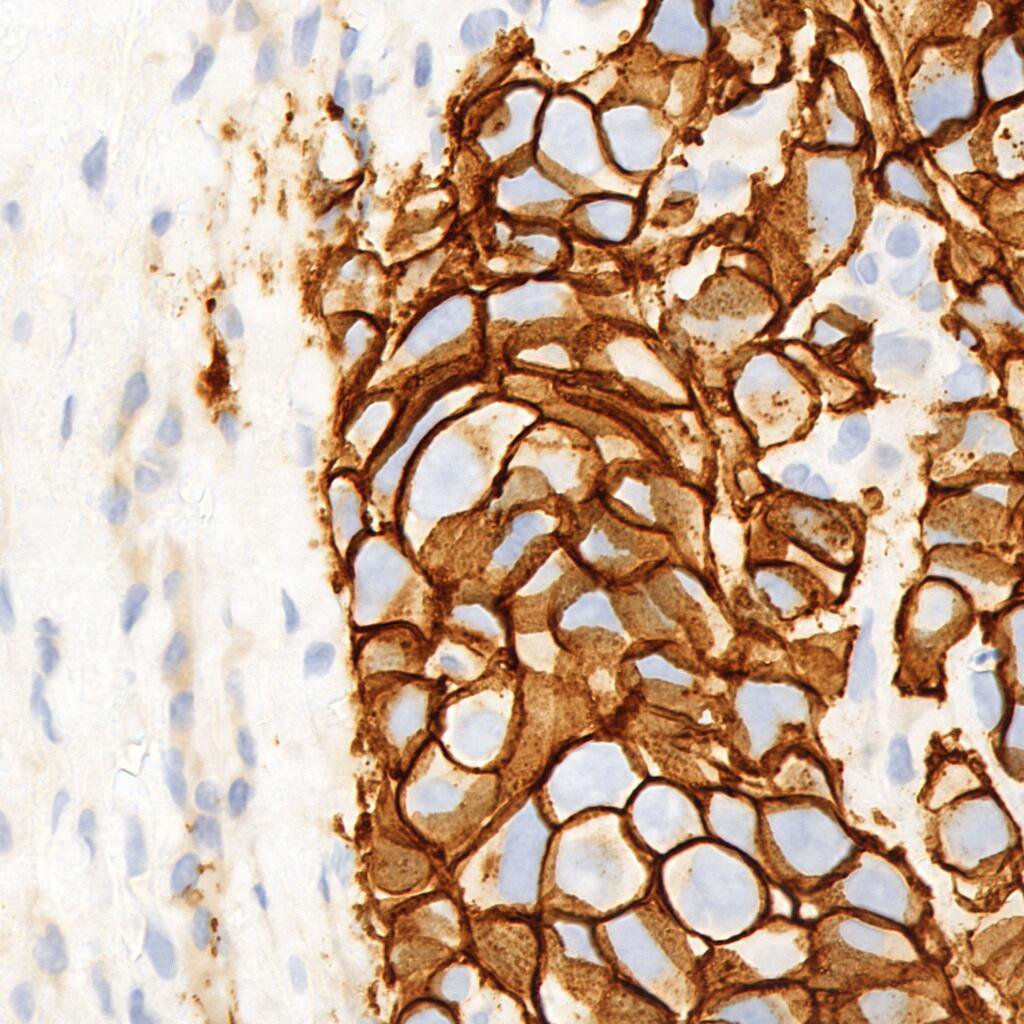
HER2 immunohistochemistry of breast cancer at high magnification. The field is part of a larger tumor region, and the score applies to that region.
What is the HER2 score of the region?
The region is positive for HER2 by immunohistochemistry (score 3+).